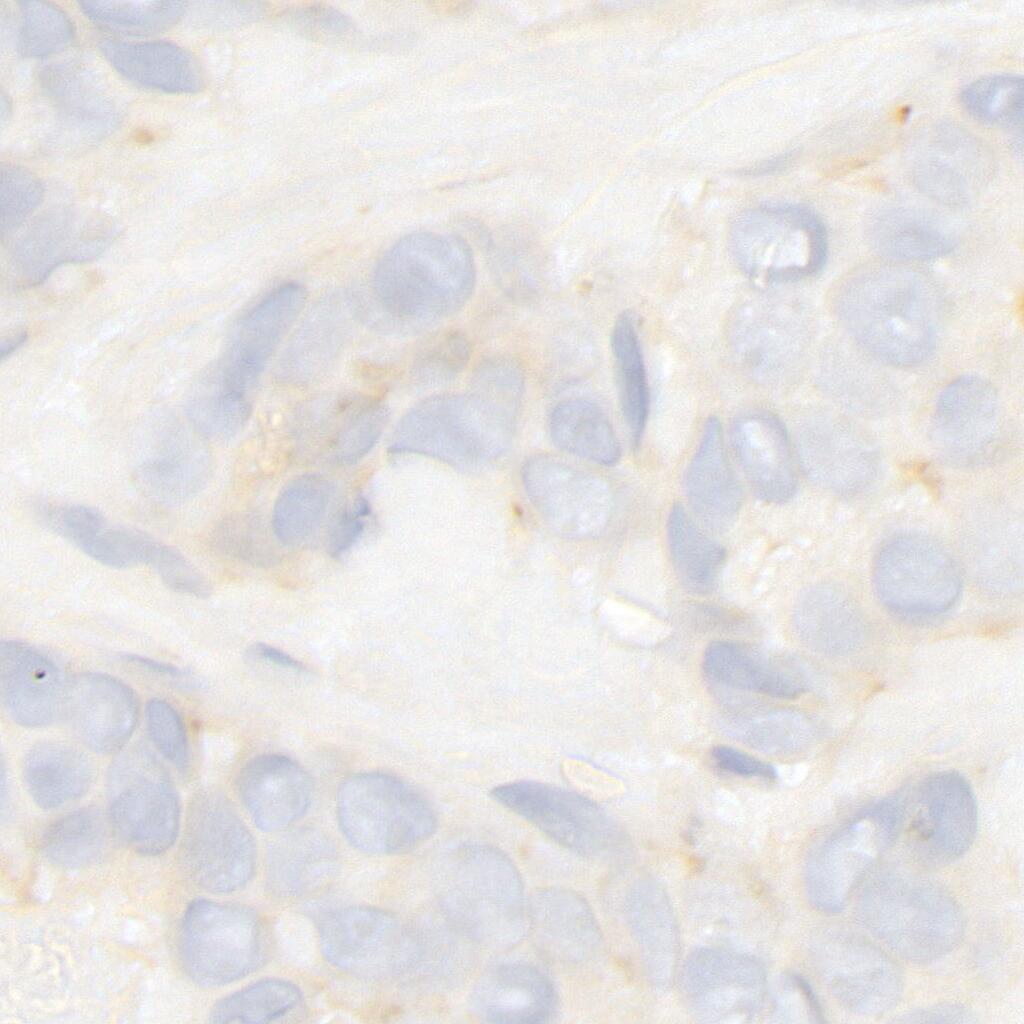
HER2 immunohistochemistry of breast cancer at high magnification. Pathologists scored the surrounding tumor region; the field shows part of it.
Region's HER2 IHC score: 0
Interpretation: negative